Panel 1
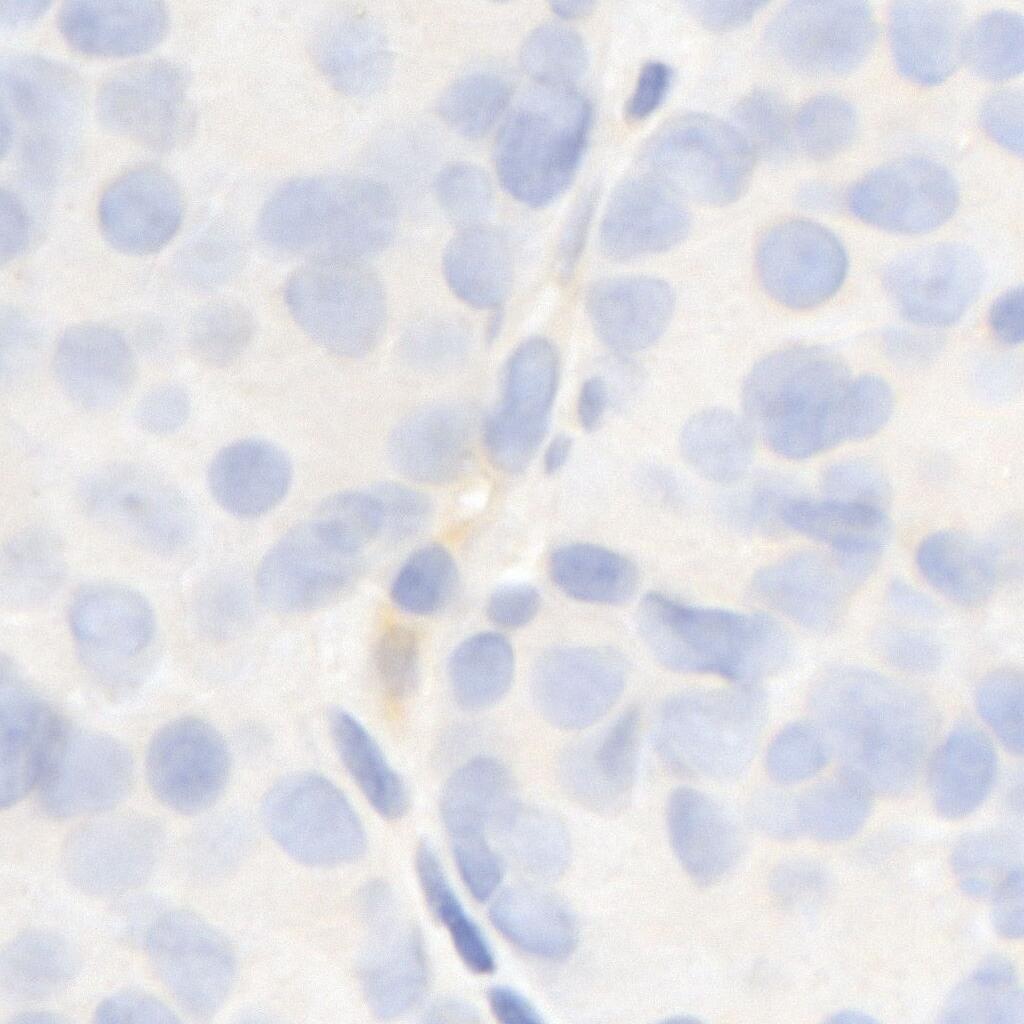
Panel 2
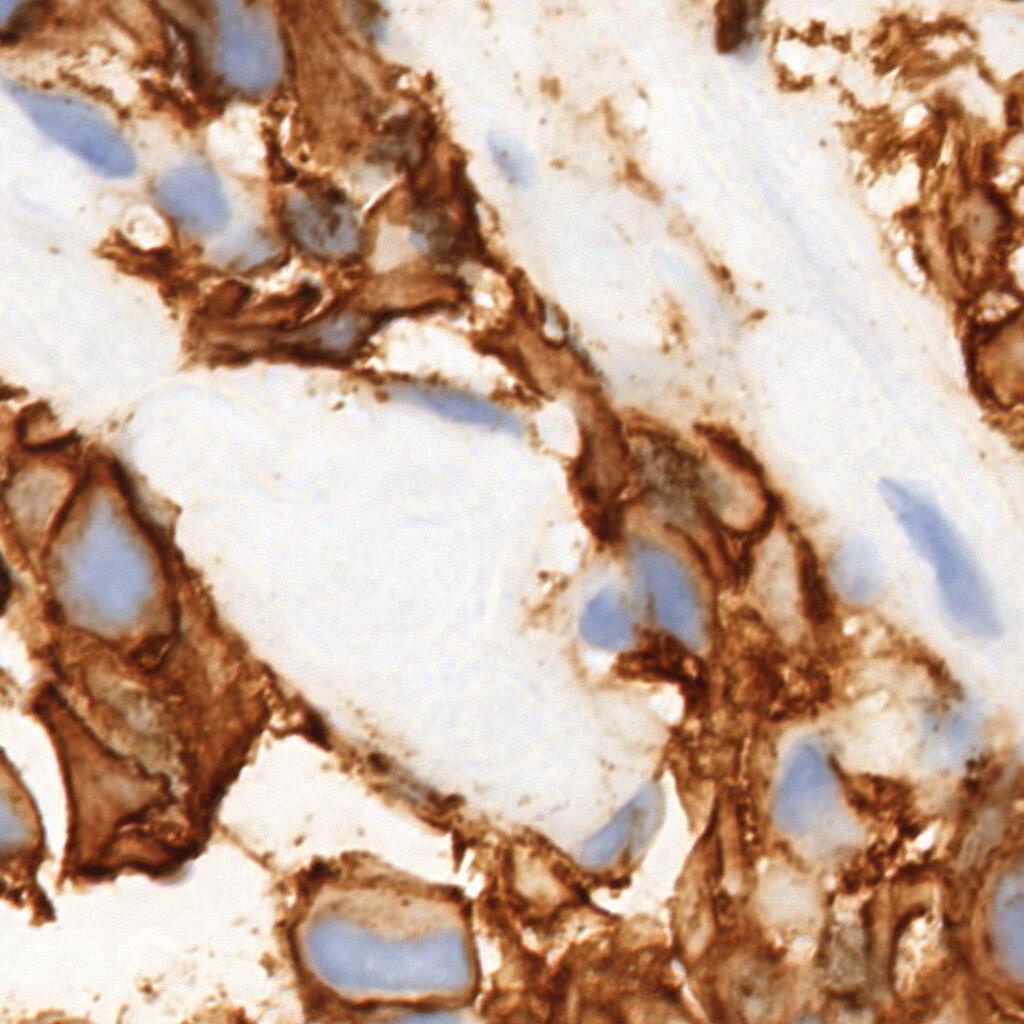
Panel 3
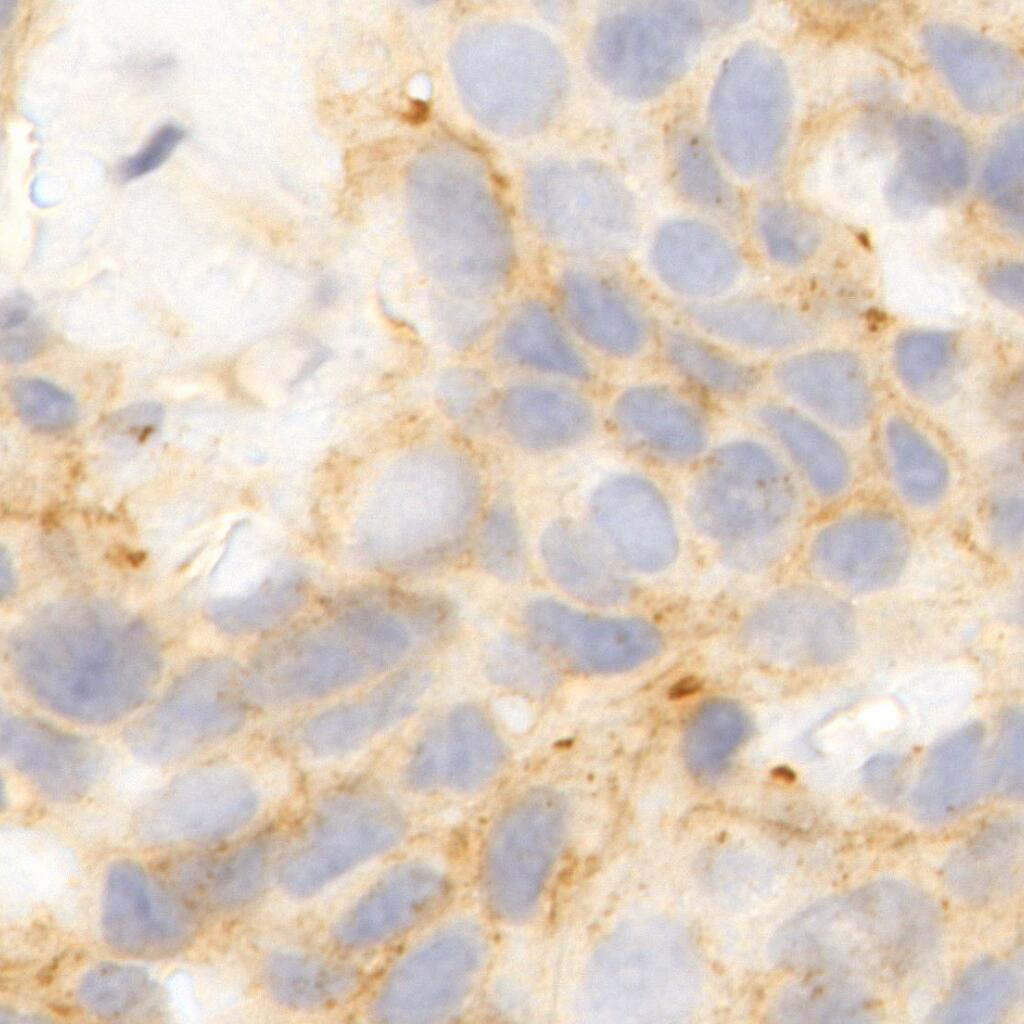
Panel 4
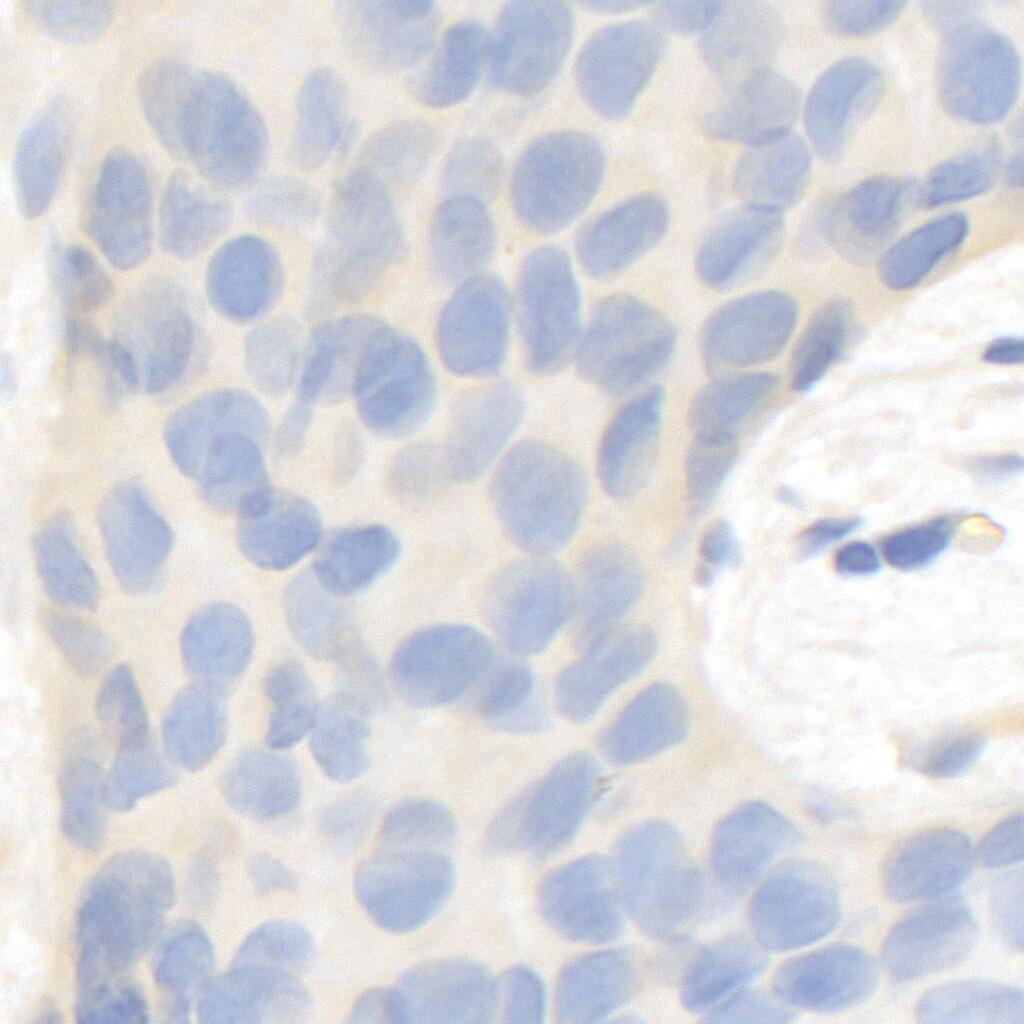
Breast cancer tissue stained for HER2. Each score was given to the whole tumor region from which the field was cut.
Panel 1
The region is negative for HER2 by immunohistochemistry (score 0).
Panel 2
The region scores 3+, a score defined as intense, complete circumferential membrane staining in over 10% of tumor cells. The result is positive.
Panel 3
The region is negative for HER2 by immunohistochemistry (score 1+).
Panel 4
Region's HER2 IHC score: 0 (negative).